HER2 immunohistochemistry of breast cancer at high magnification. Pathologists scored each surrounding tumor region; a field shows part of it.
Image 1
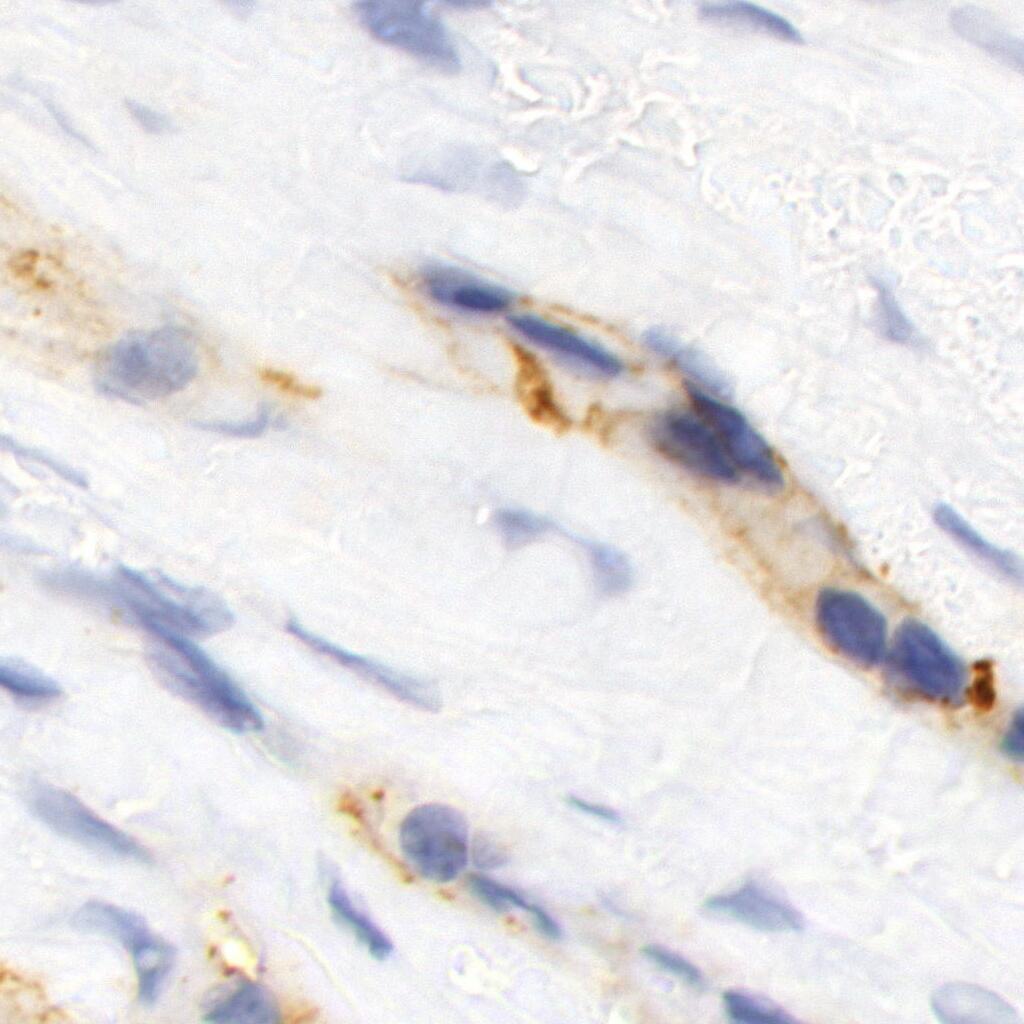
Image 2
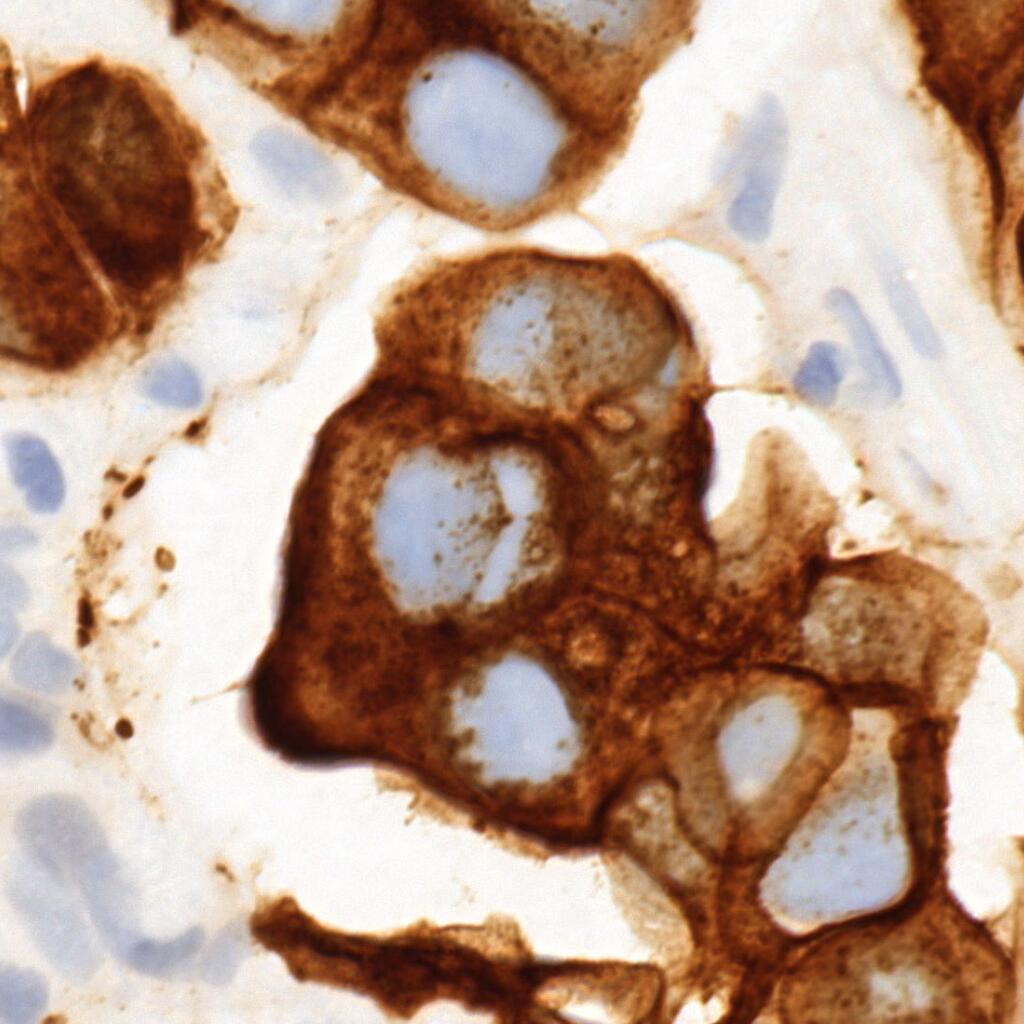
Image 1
{"region_her2_score": "1+", "interpretation": "negative"}
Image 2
{"region_her2_score": "3+", "interpretation": "positive"}